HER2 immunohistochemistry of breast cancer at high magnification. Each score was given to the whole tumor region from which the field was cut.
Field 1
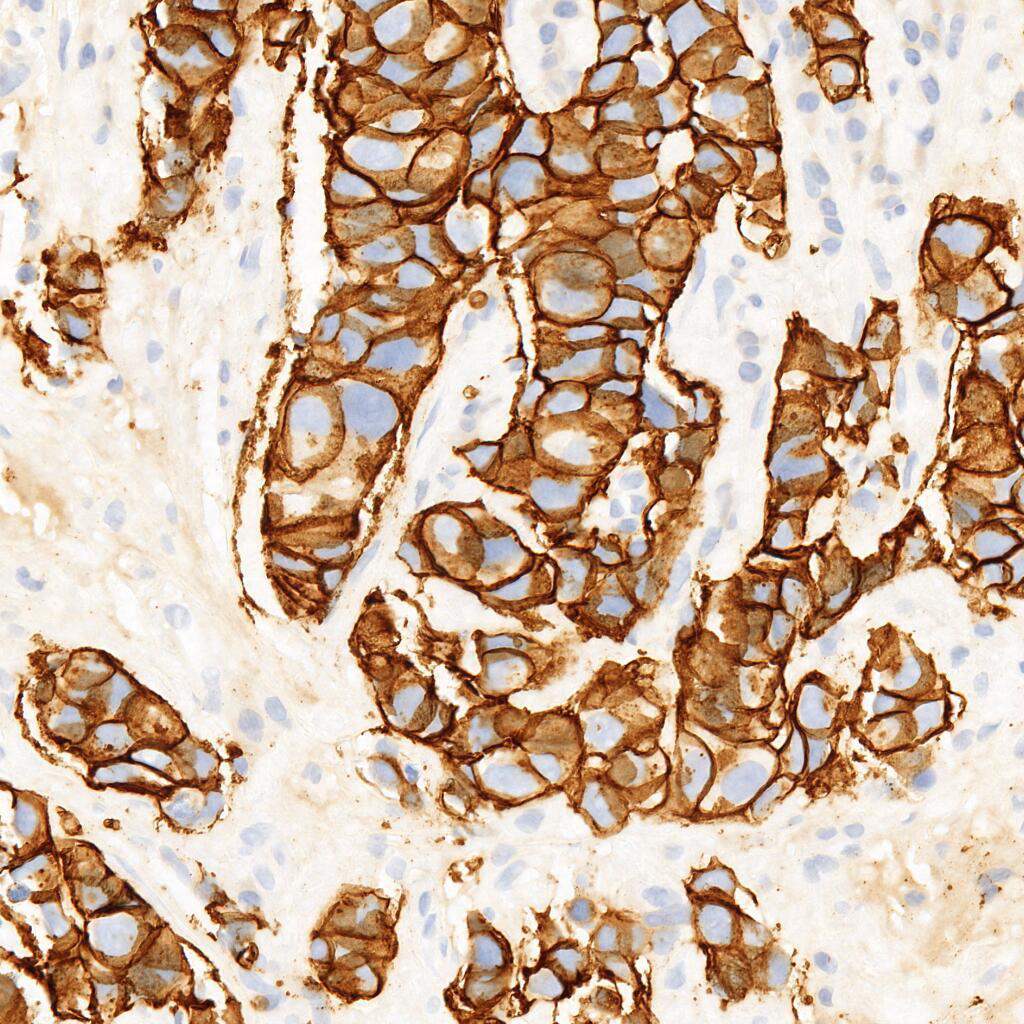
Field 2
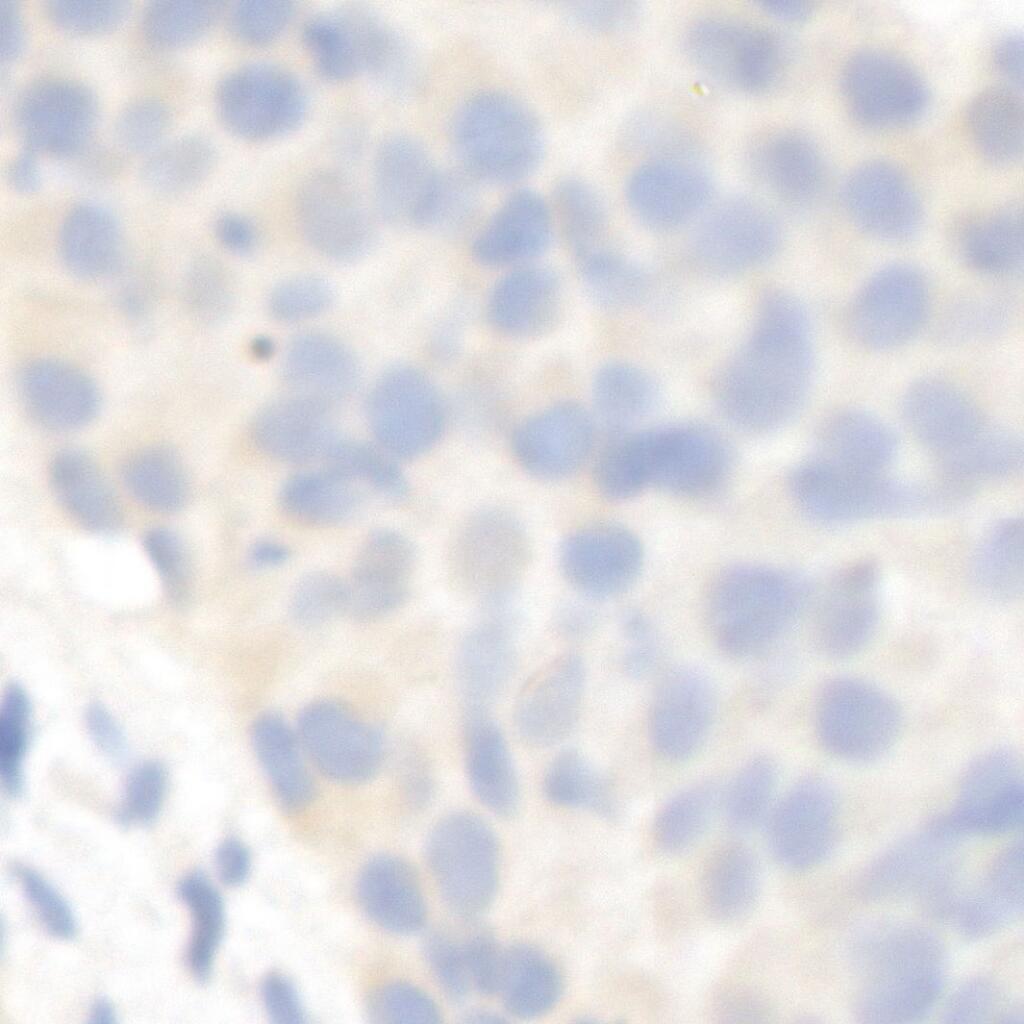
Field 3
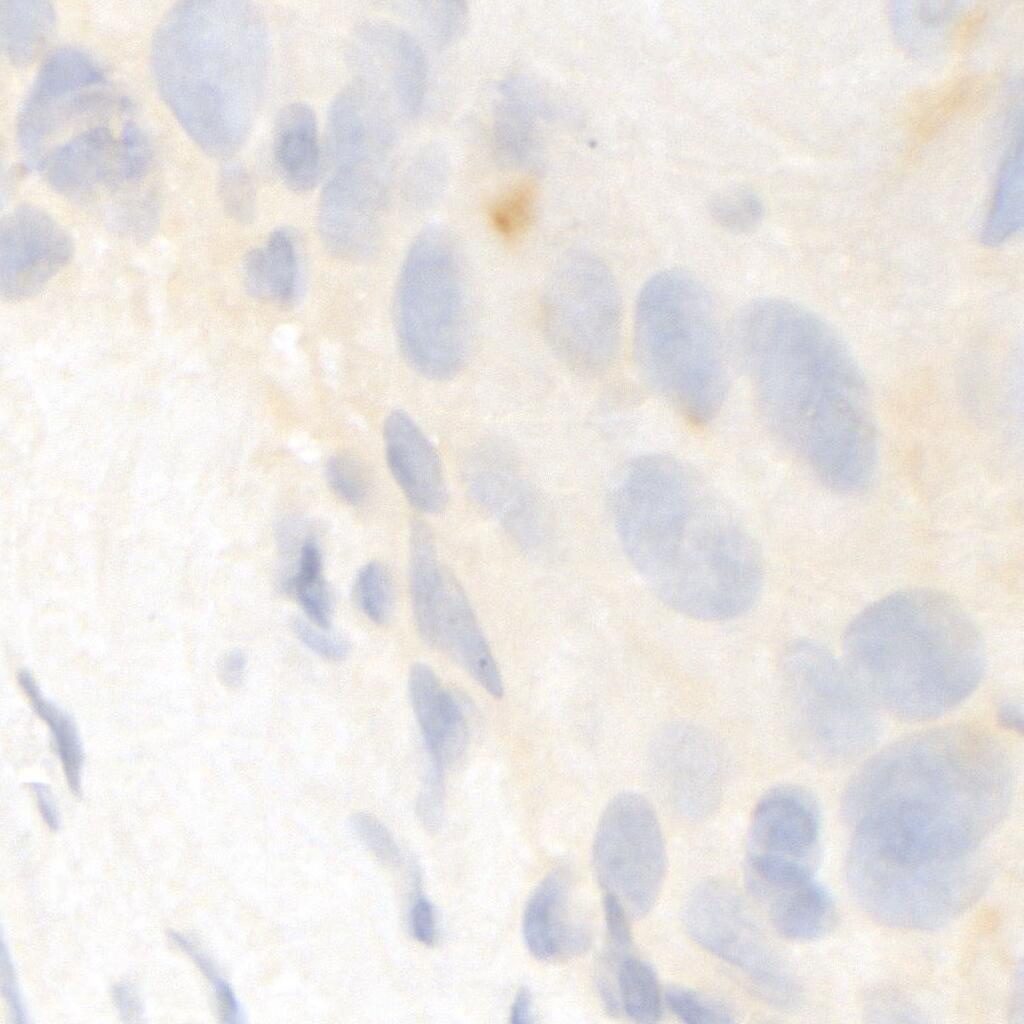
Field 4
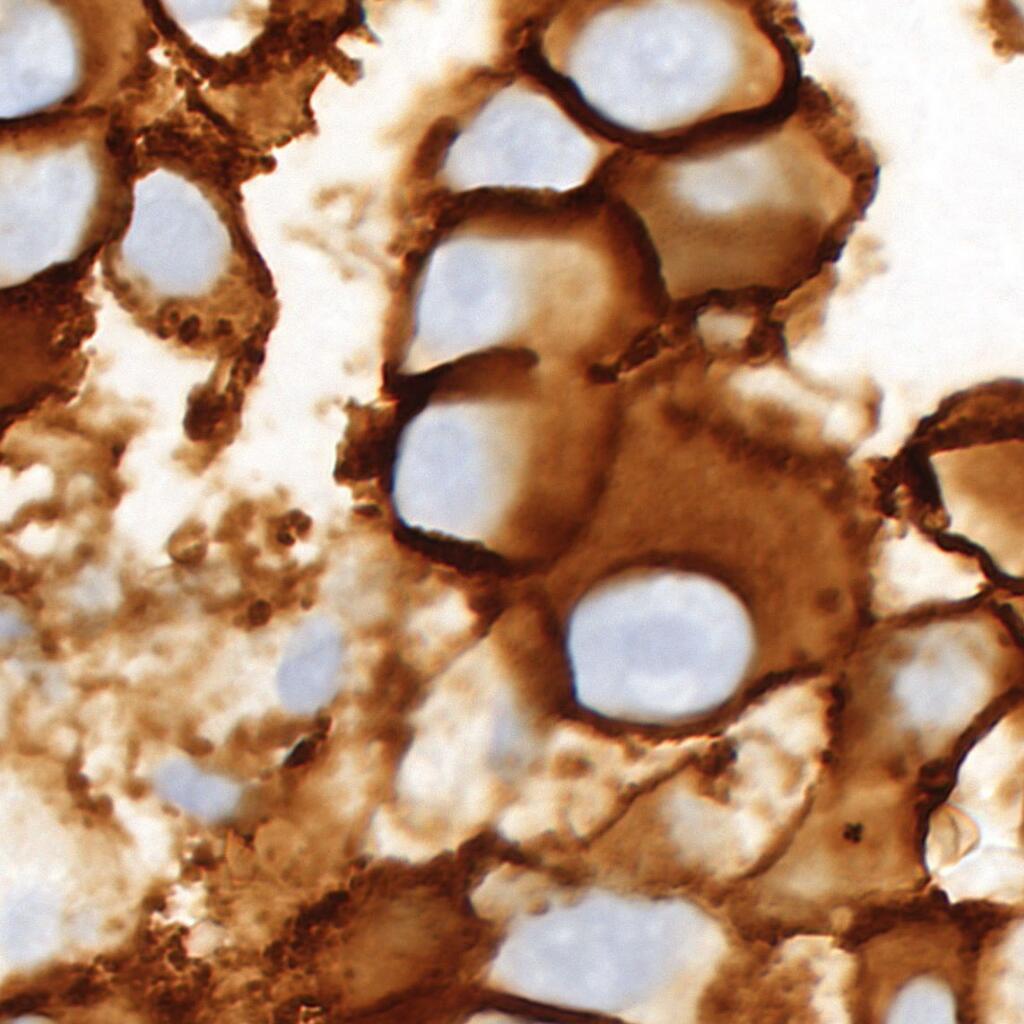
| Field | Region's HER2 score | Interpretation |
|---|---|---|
| 1 | 3+ | positive |
| 2 | 0 | negative |
| 3 | 1+ | negative |
| 4 | 3+ | positive |